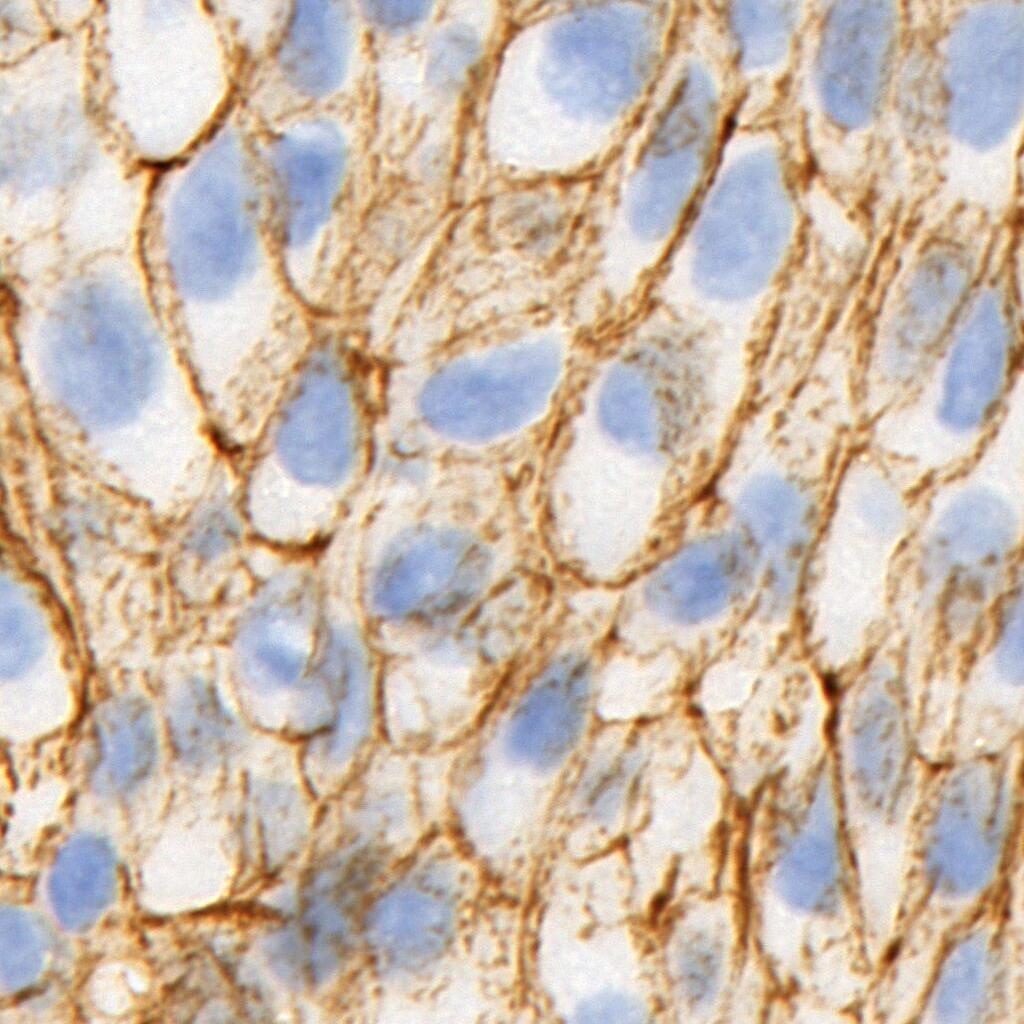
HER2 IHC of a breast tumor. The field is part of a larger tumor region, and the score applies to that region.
The region is equivocal for HER2 by immunohistochemistry (score 2+). One field does not decide a patient's score, which is read over all tumor cells in the specimen.